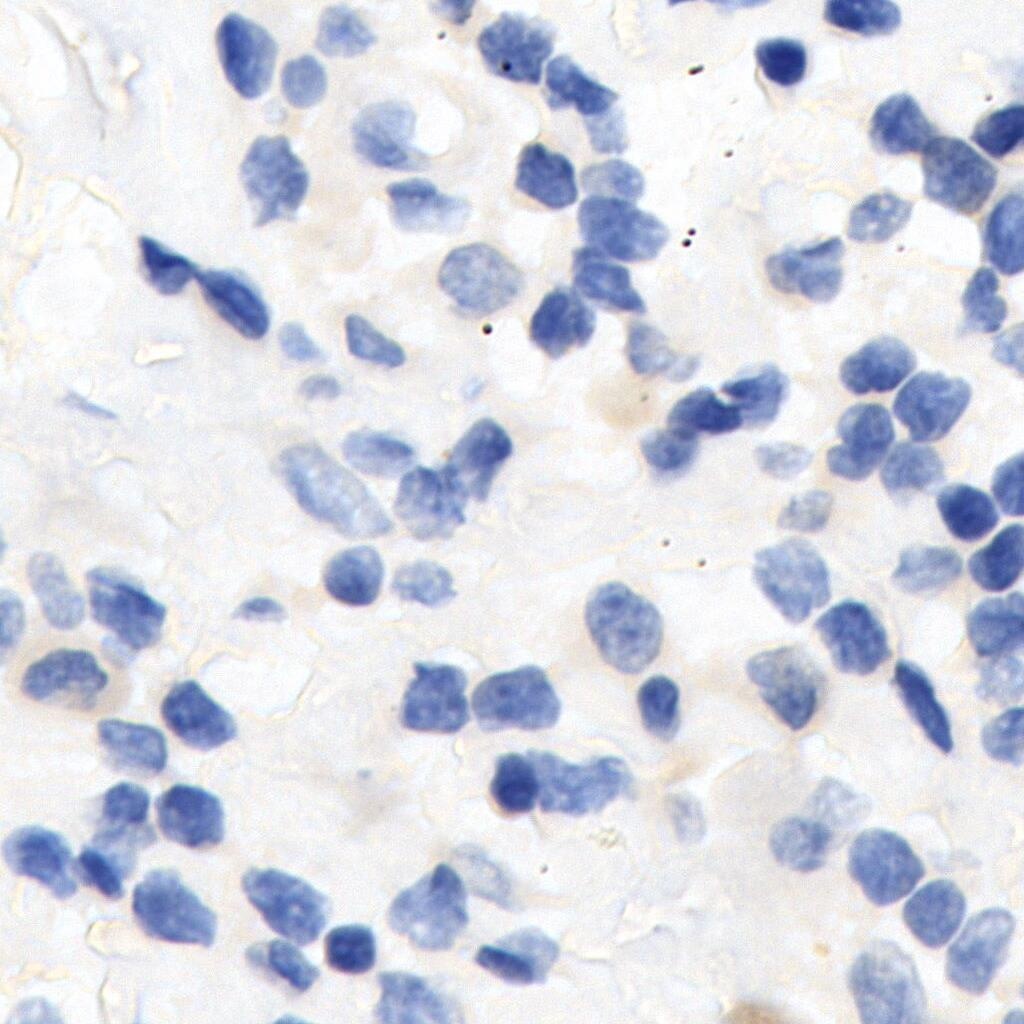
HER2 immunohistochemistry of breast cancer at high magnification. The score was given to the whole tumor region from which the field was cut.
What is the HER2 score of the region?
Region's HER2 IHC score: 0, negative. A patient's HER2 score is read over the whole tumor, not one field.